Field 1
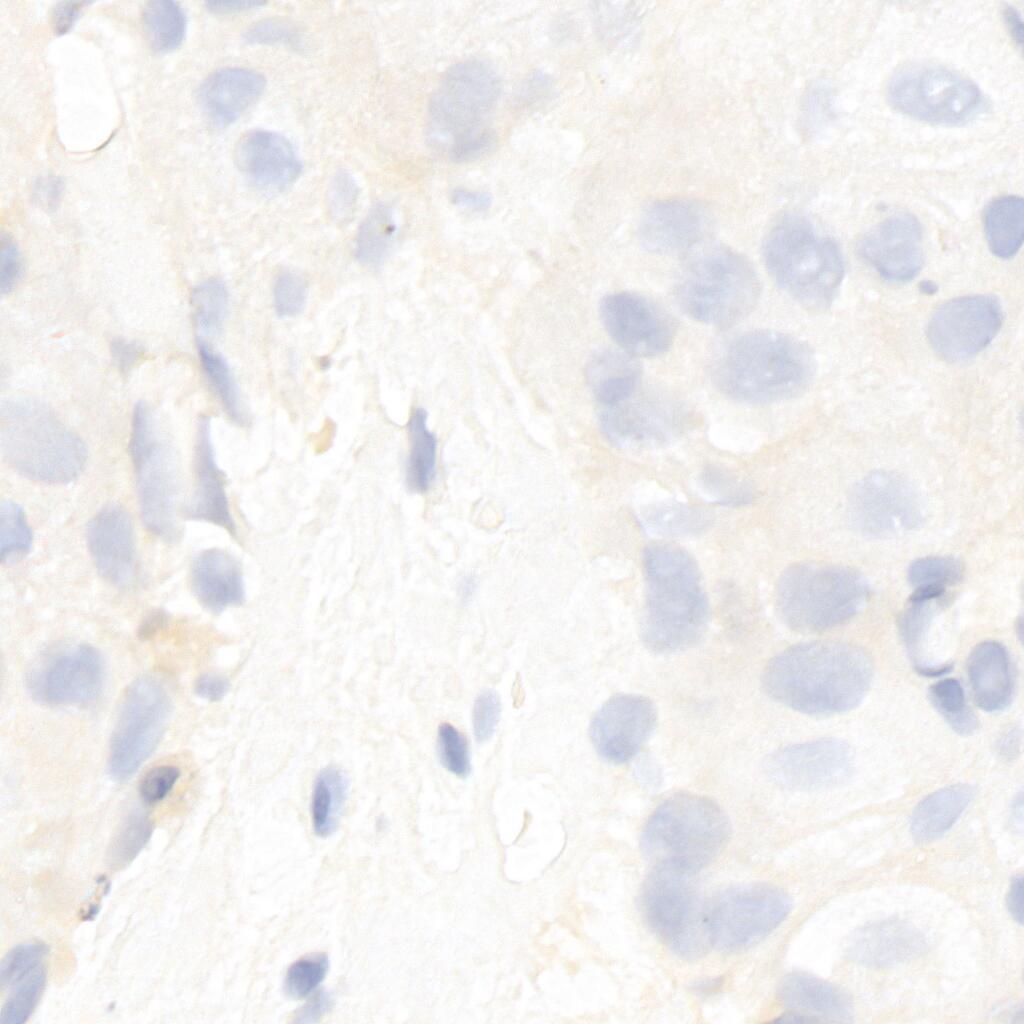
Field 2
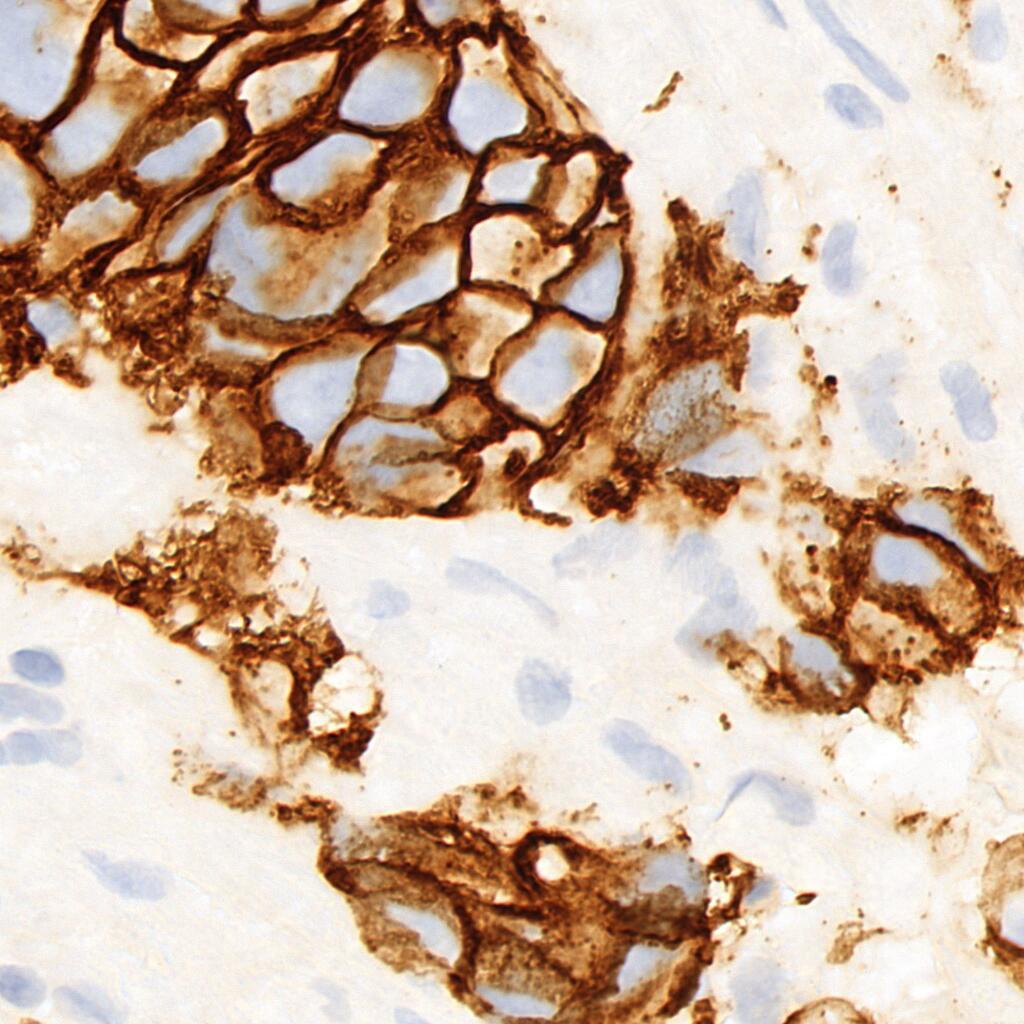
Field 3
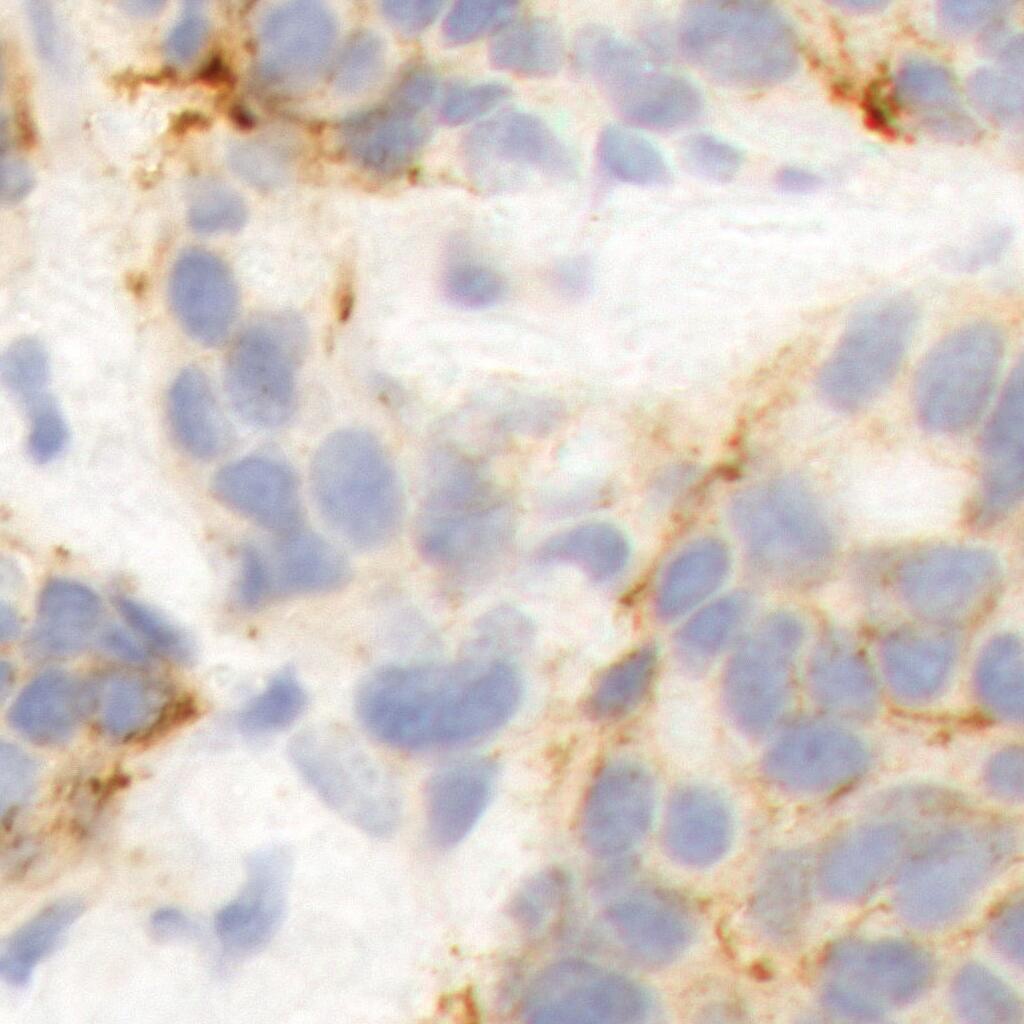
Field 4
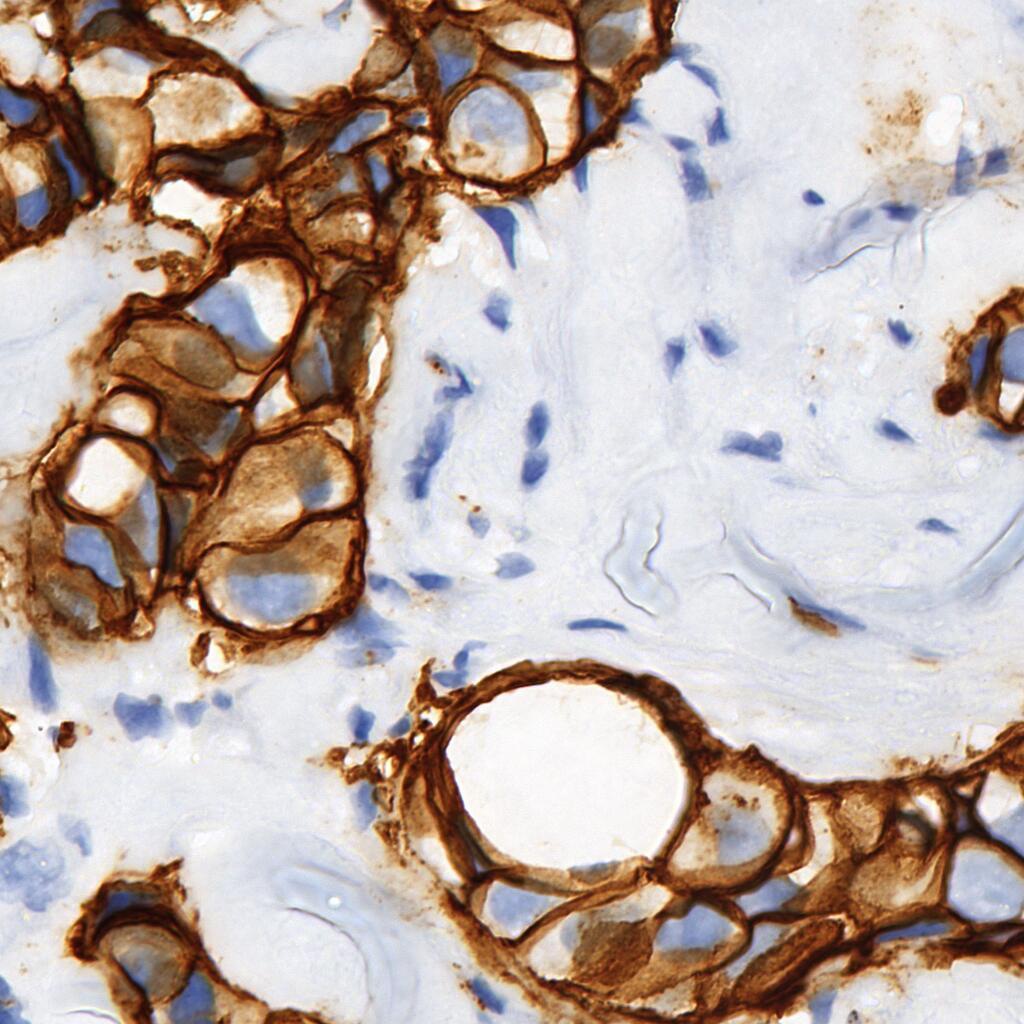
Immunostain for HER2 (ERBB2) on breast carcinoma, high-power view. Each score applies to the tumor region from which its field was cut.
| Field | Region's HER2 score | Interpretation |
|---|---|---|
| 1 | 0 | negative |
| 2 | 3+ | positive |
| 3 | 1+ | negative |
| 4 | 3+ | positive |